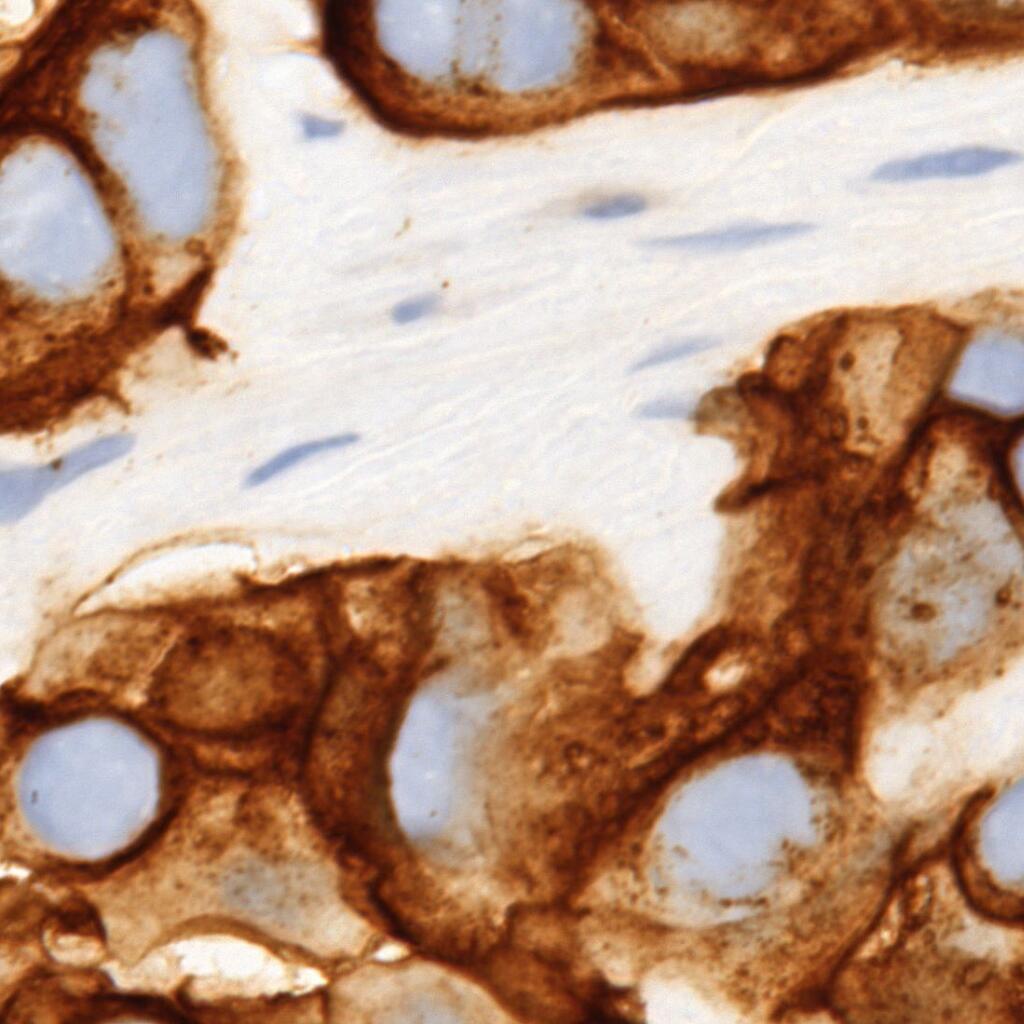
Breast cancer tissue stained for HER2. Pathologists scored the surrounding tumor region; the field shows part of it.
{"region_her2_ihc_score": "3+", "interpretation": "positive"}